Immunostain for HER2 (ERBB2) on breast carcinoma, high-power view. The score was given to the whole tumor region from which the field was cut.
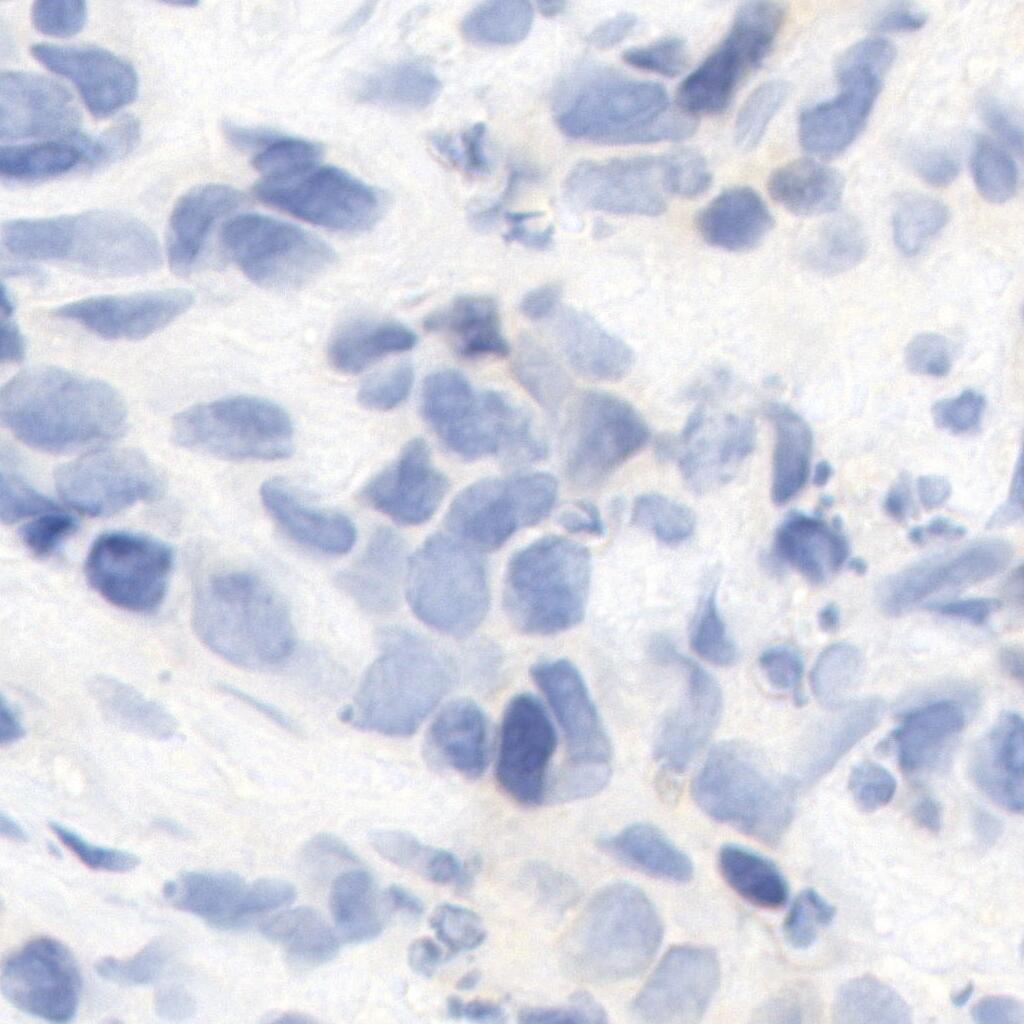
The region is negative for HER2 by immunohistochemistry (score 0).